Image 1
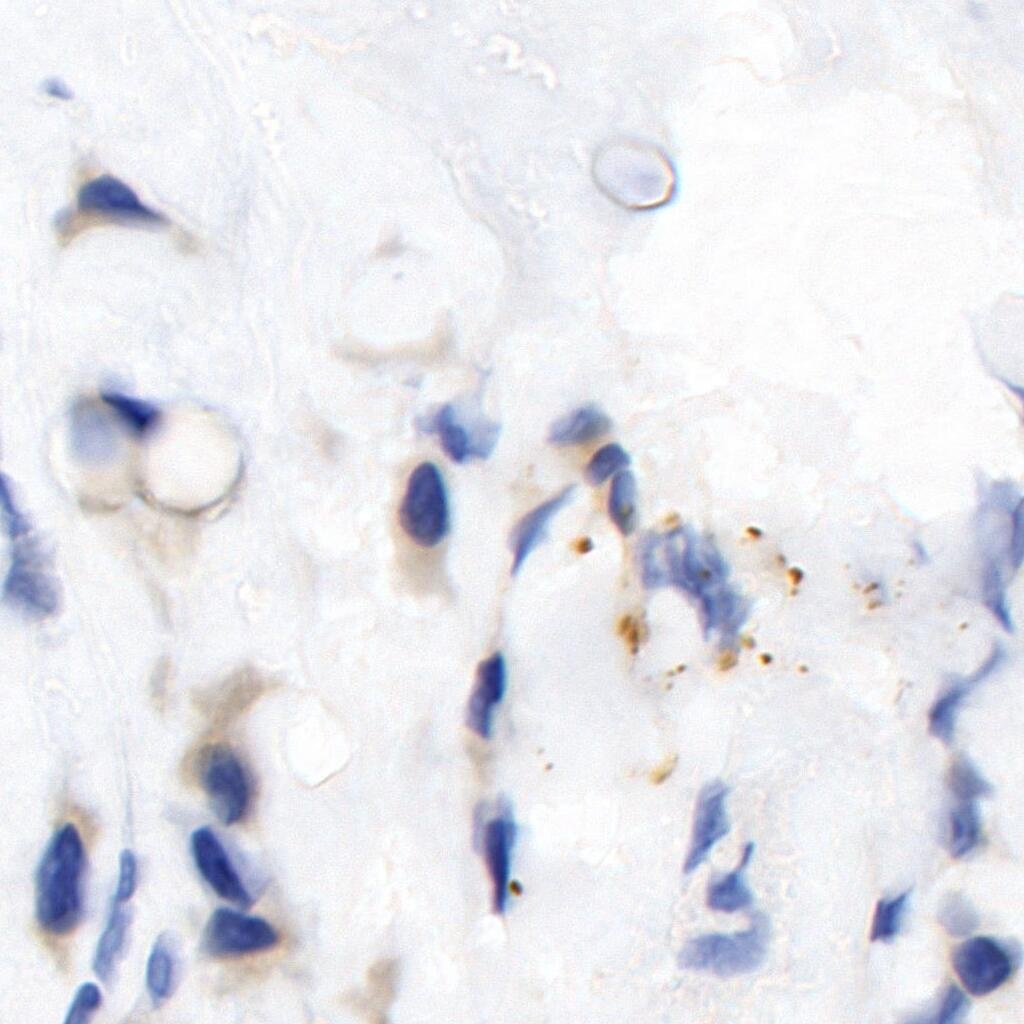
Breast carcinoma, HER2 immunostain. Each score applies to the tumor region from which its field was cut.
{"region_her2_score": "0", "interpretation": "negative"}
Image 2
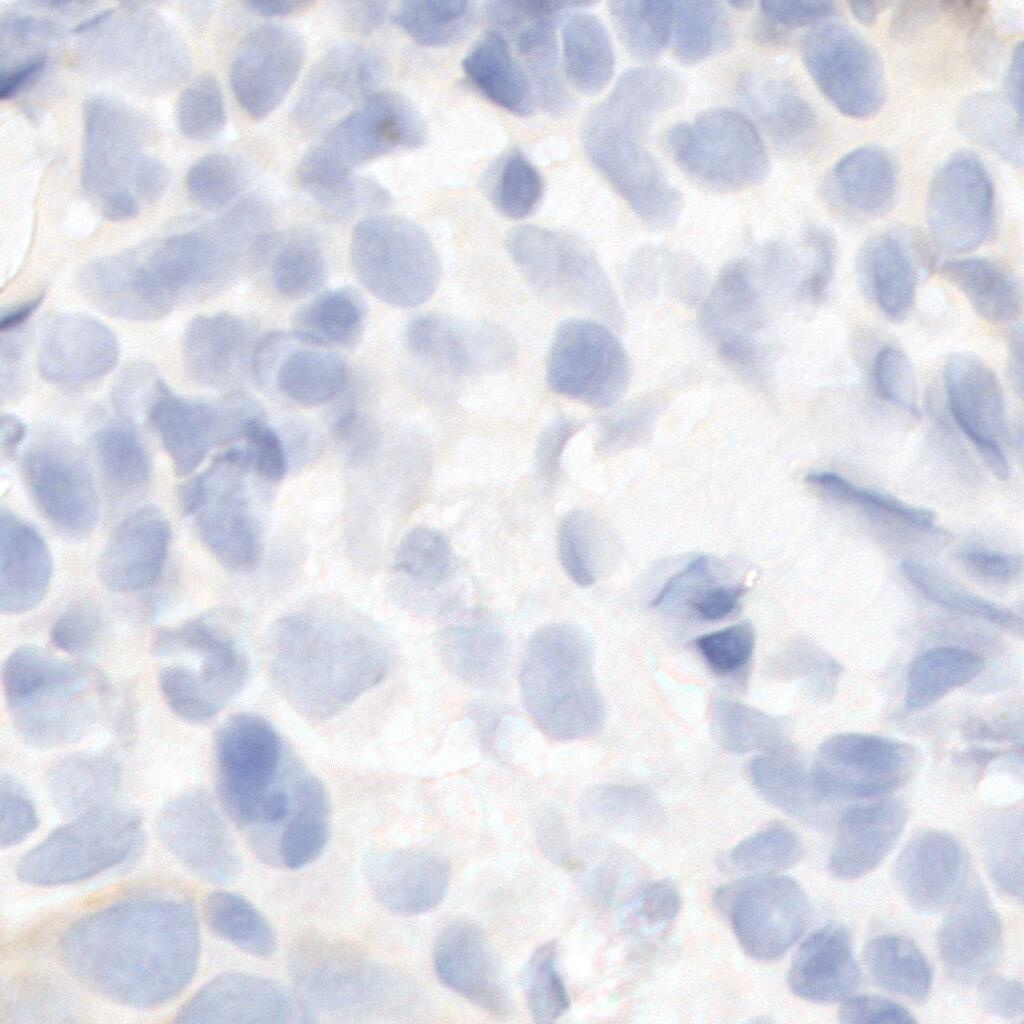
{"region_her2_ihc_score": "0", "interpretation": "negative"}